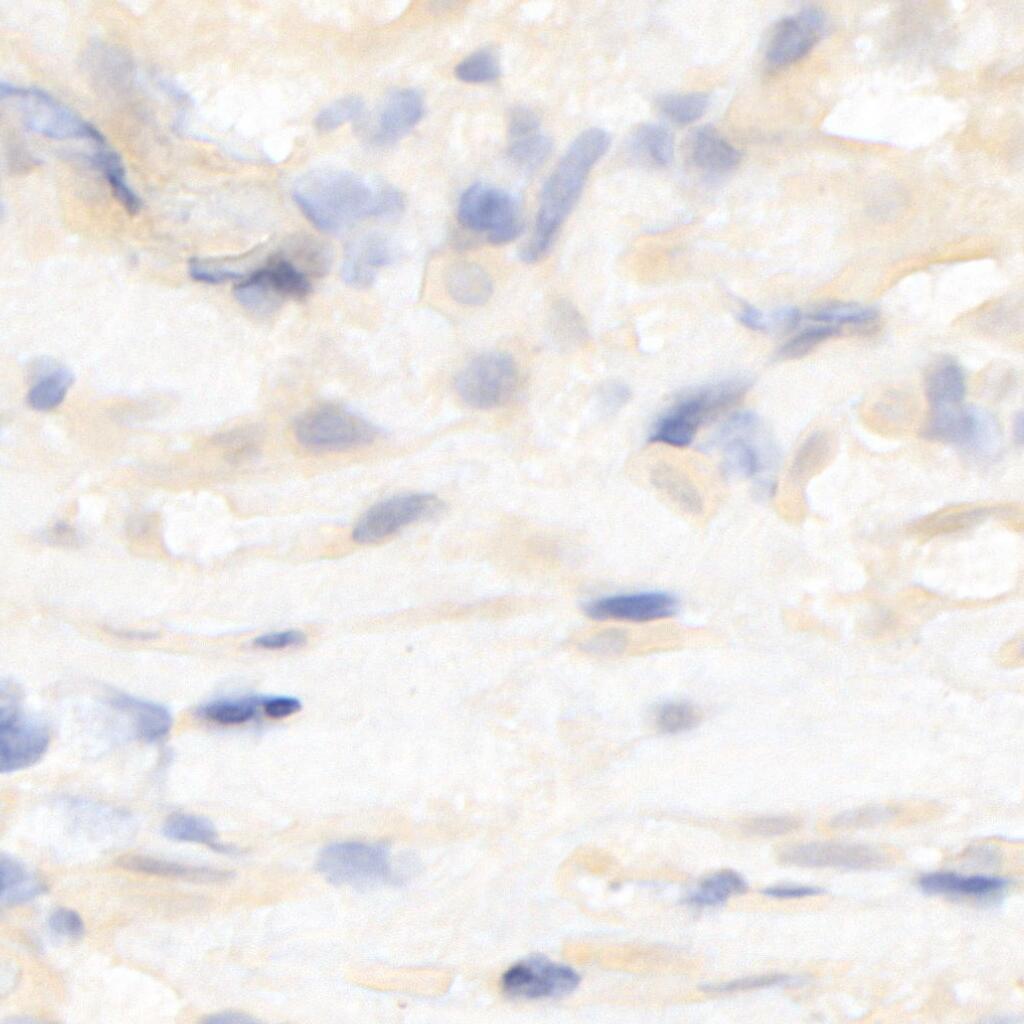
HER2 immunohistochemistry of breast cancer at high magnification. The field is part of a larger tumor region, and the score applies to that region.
The region is negative for HER2 by immunohistochemistry (score 0). A patient's HER2 score is read over the whole tumor, not one field.